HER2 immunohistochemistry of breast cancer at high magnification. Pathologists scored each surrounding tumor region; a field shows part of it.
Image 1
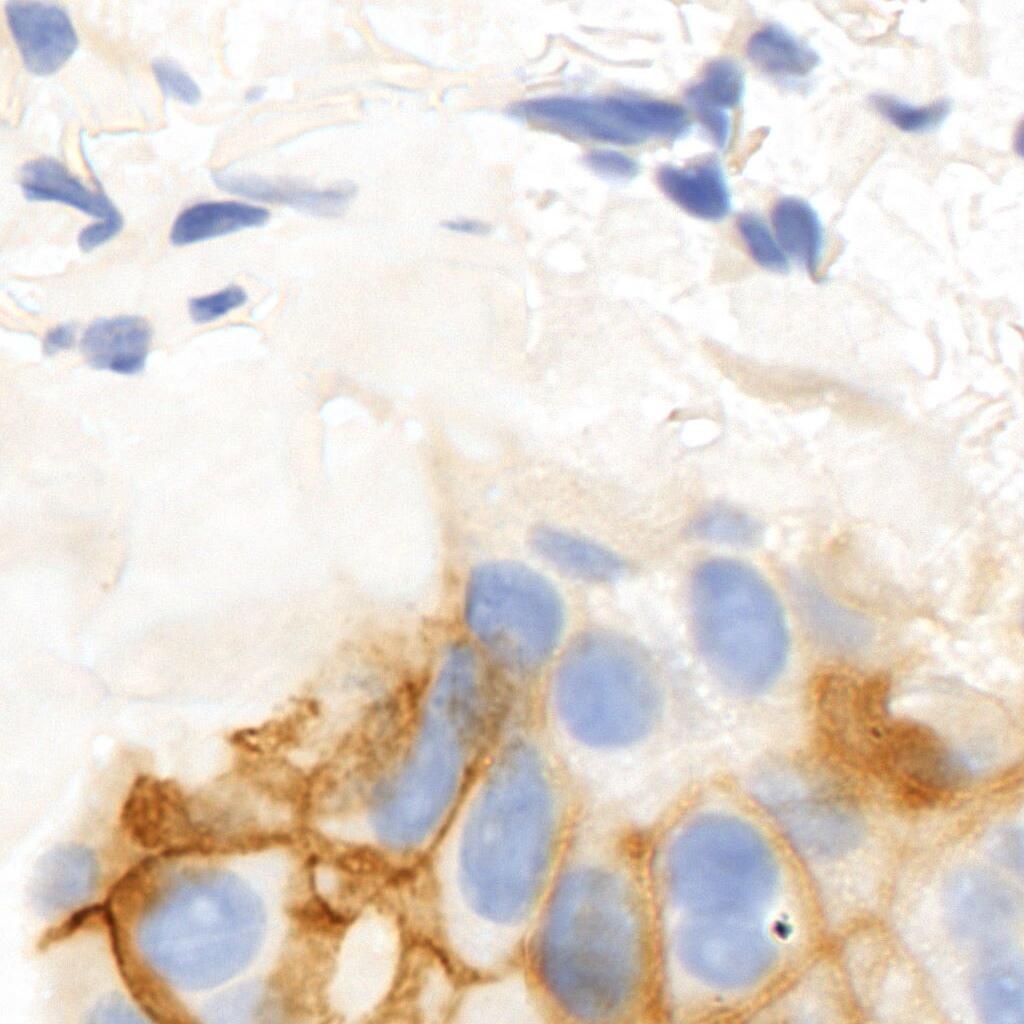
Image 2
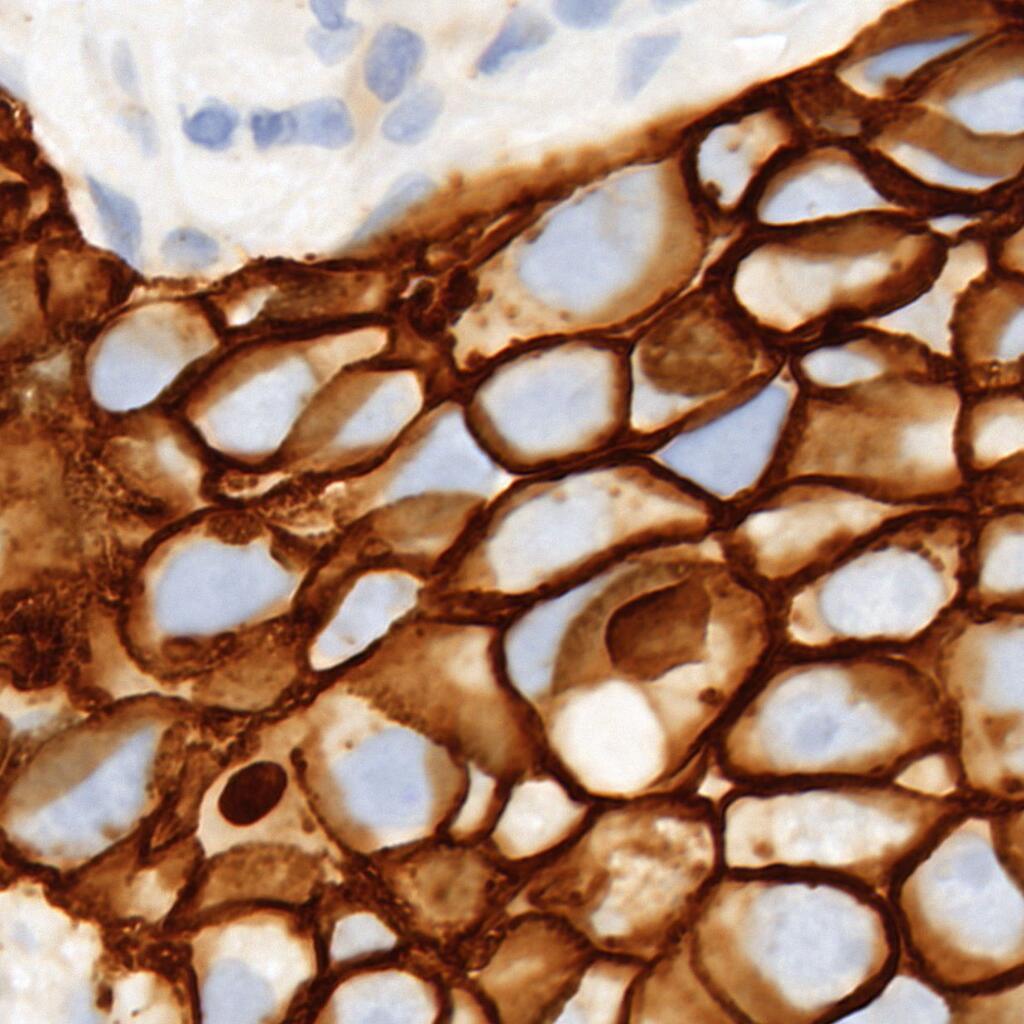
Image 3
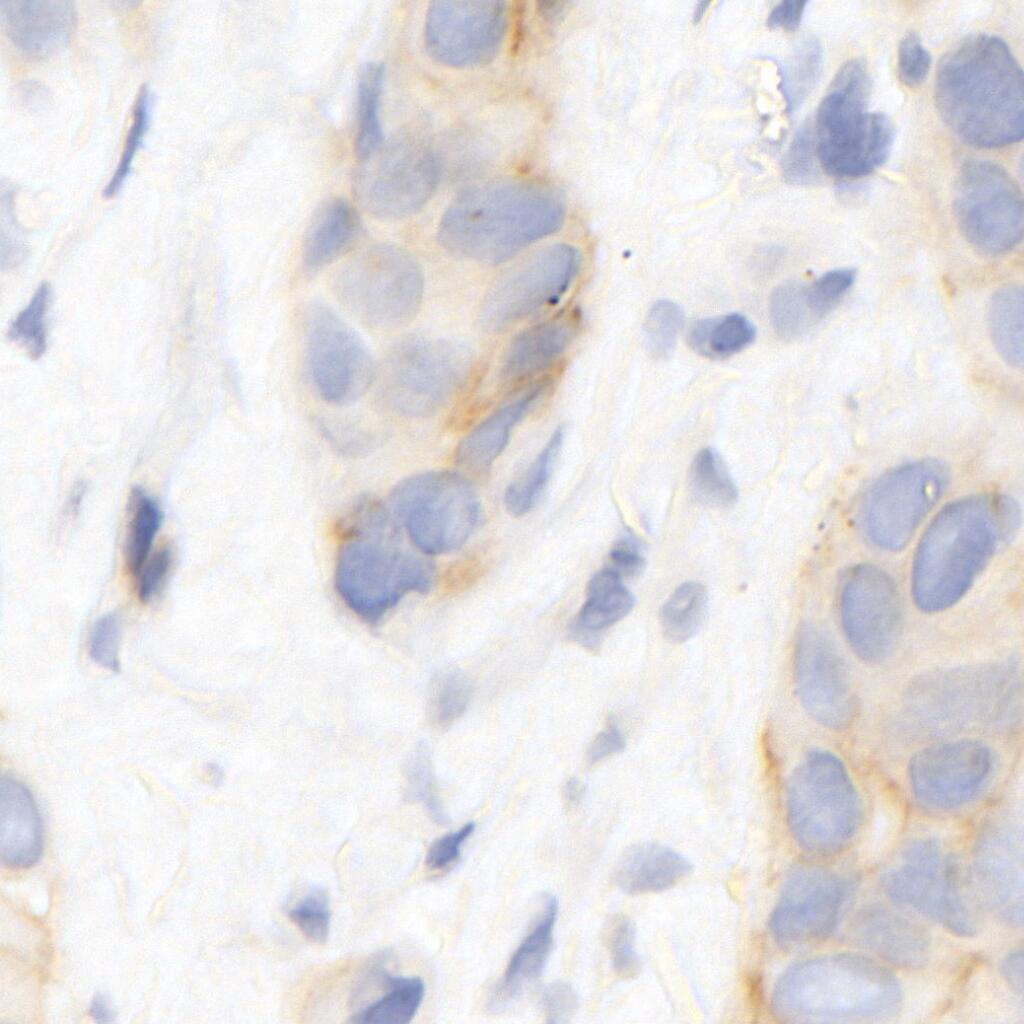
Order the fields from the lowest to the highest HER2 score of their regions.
Image 3 (1+), Image 1 (2+), Image 2 (3+).
Image 1: equivocal.
Image 2: positive.
Image 3: negative.